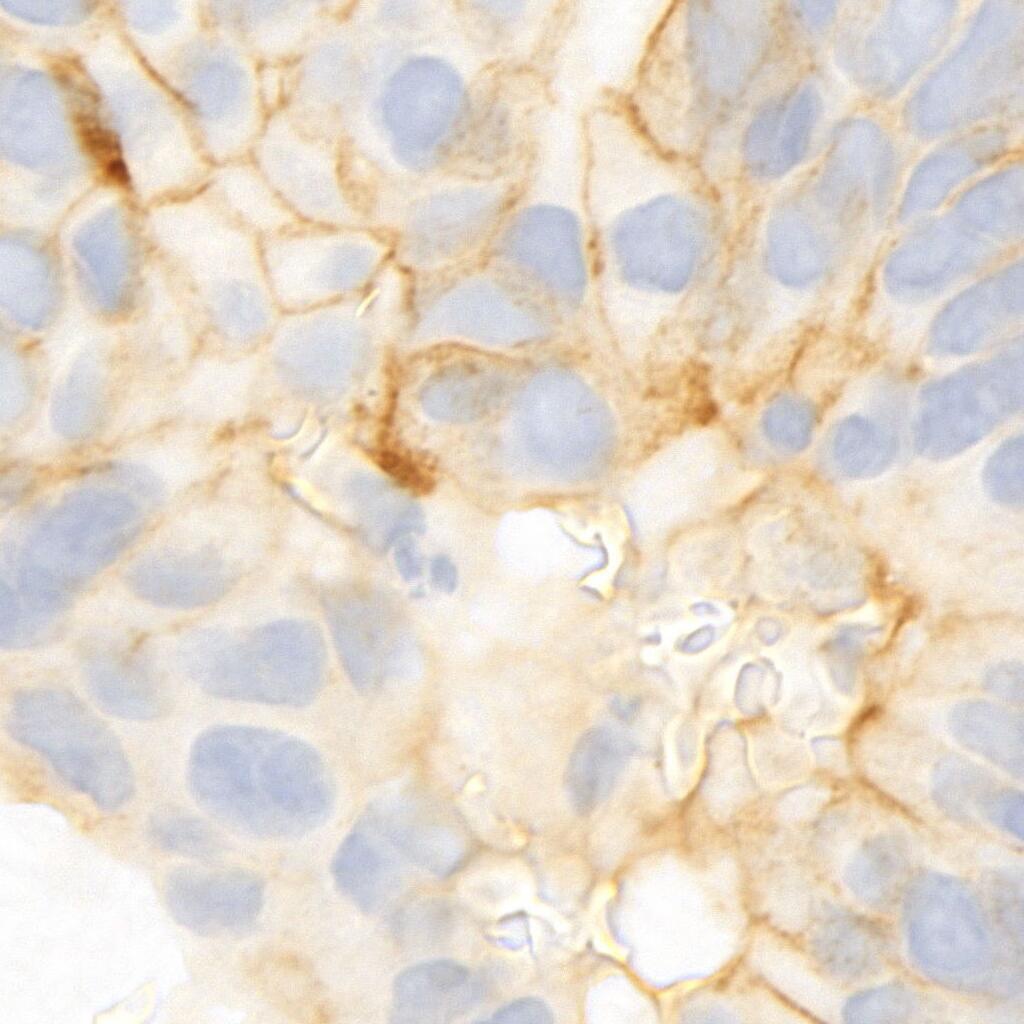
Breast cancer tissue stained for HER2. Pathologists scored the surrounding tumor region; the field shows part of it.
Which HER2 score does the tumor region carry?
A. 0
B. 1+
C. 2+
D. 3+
B. 1+